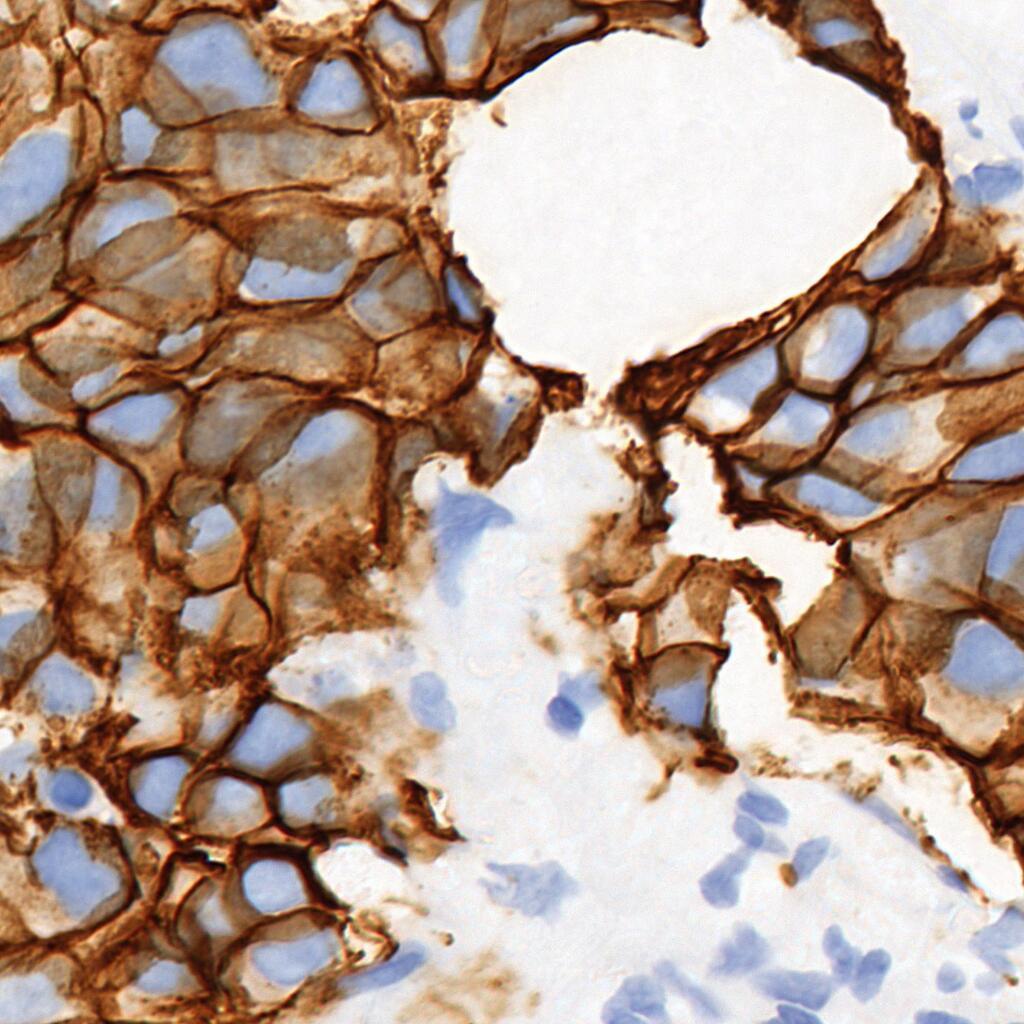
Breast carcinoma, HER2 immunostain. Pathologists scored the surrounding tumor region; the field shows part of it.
Region's HER2 IHC score: 3+
Interpretation: positive